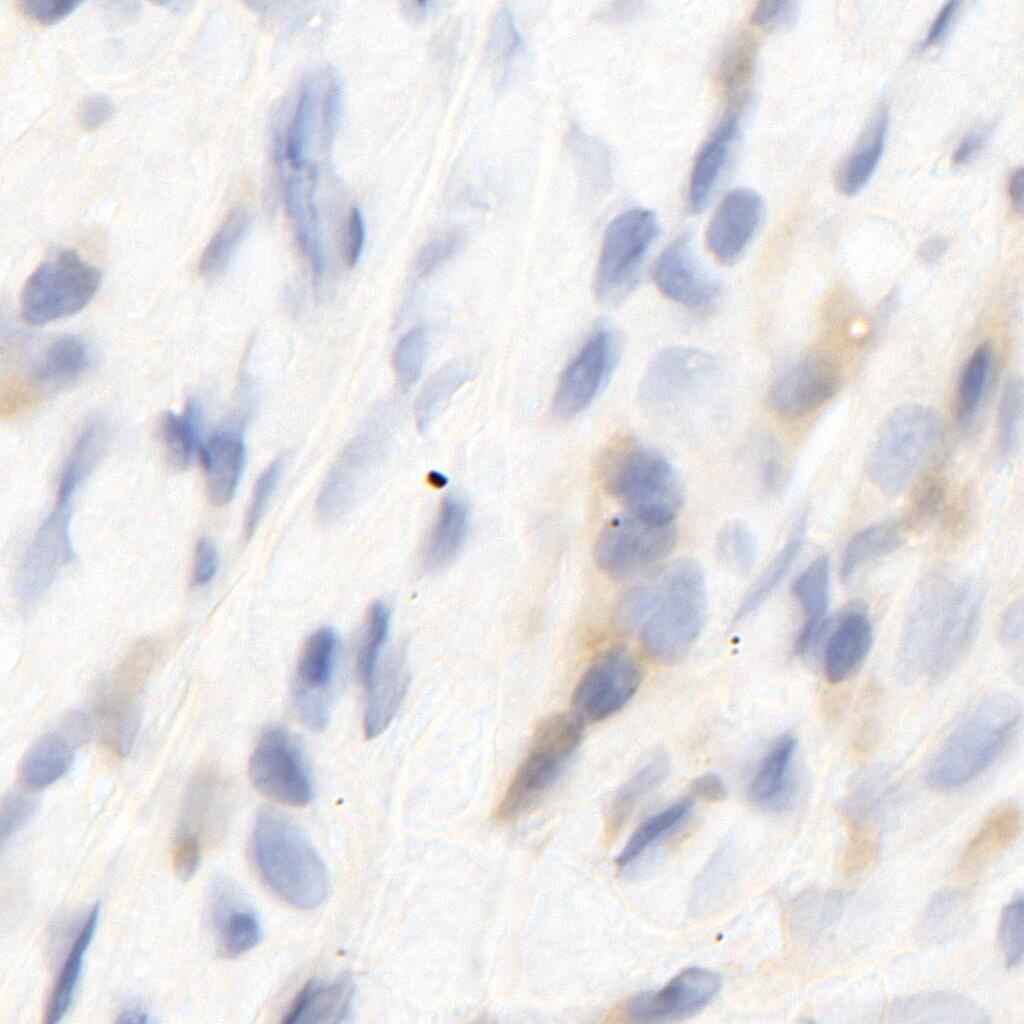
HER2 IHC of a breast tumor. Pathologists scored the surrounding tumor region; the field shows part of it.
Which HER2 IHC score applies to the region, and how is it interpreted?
The region scores 0, which is negative.